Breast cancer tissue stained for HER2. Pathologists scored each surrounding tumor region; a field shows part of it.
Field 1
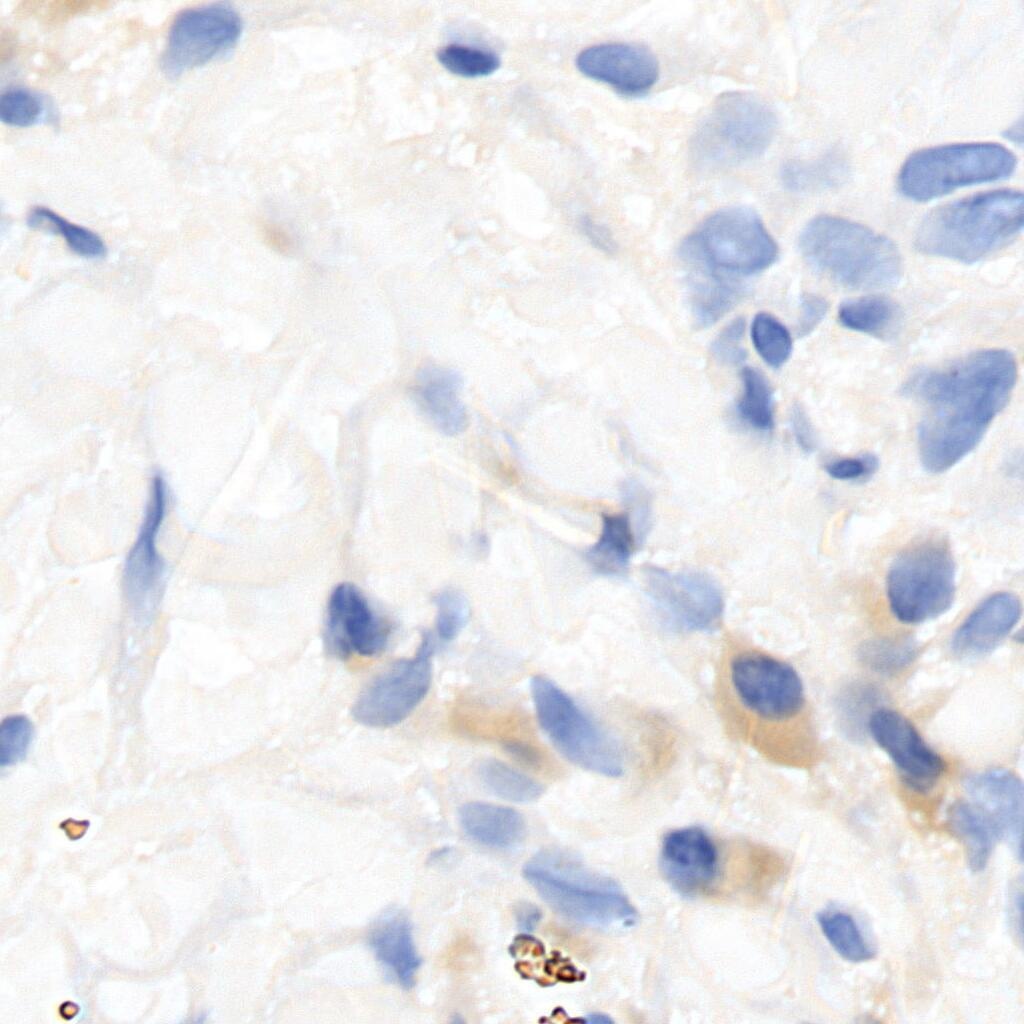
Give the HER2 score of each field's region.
The region scores 0, which is negative.
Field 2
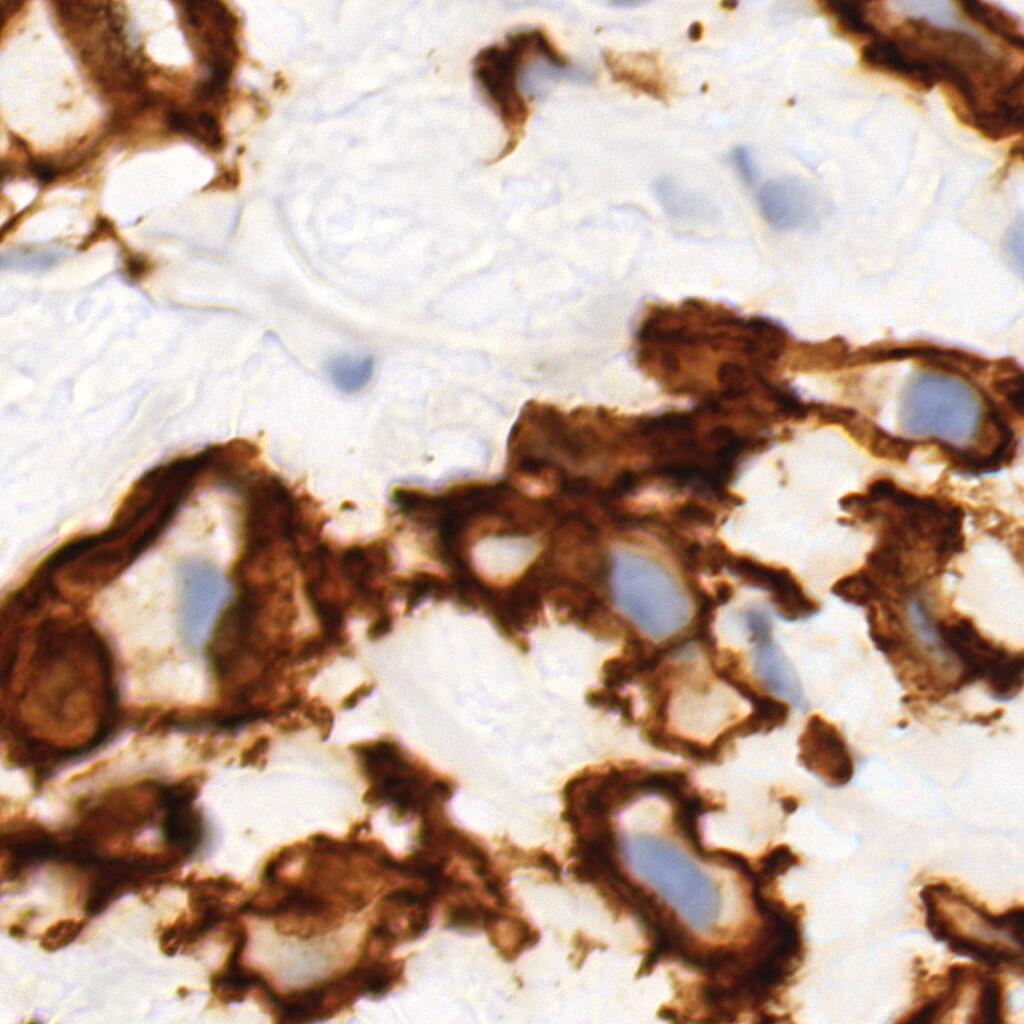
The region scores 3+, which is positive.
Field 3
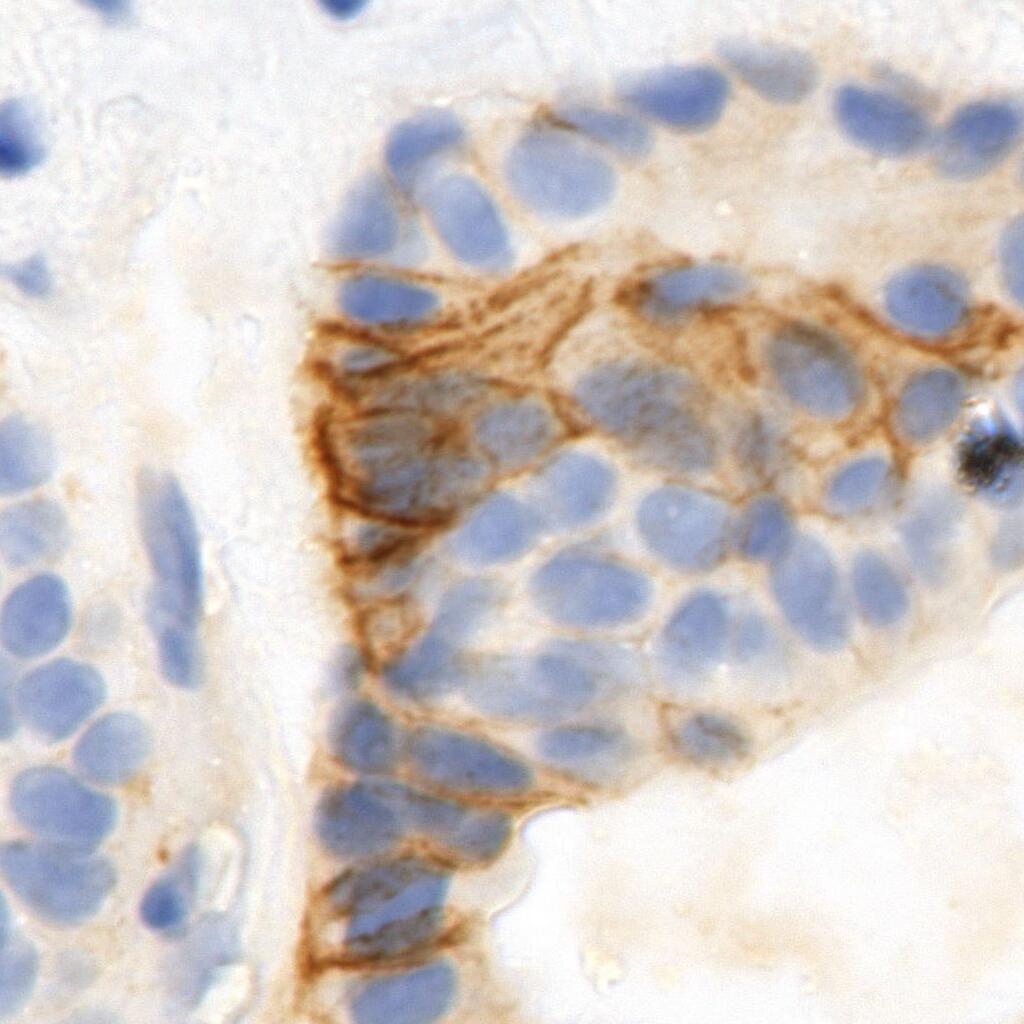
IHC score of the tumor region: 2+, equivocal. This score means weak to moderate complete membrane staining in more than 10% of tumor cells.
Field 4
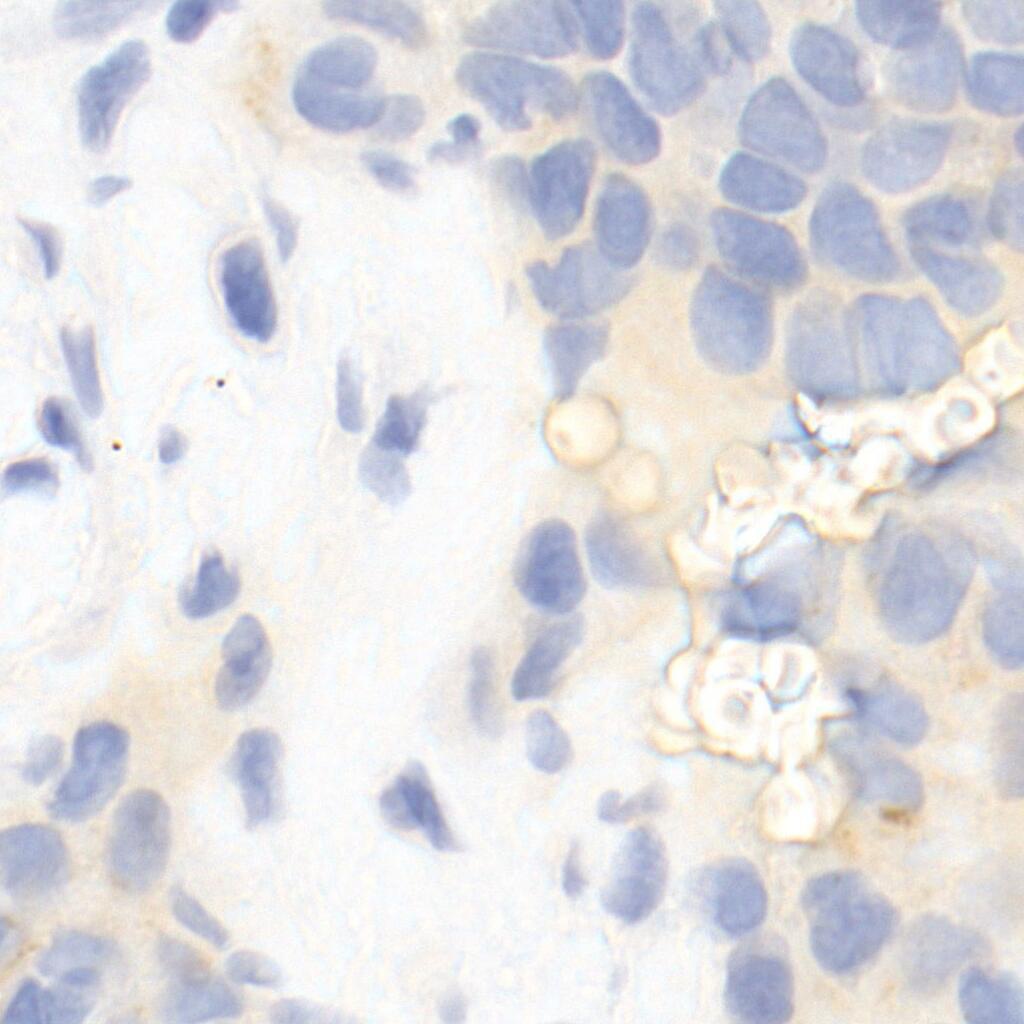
The region scores 0, which is negative.